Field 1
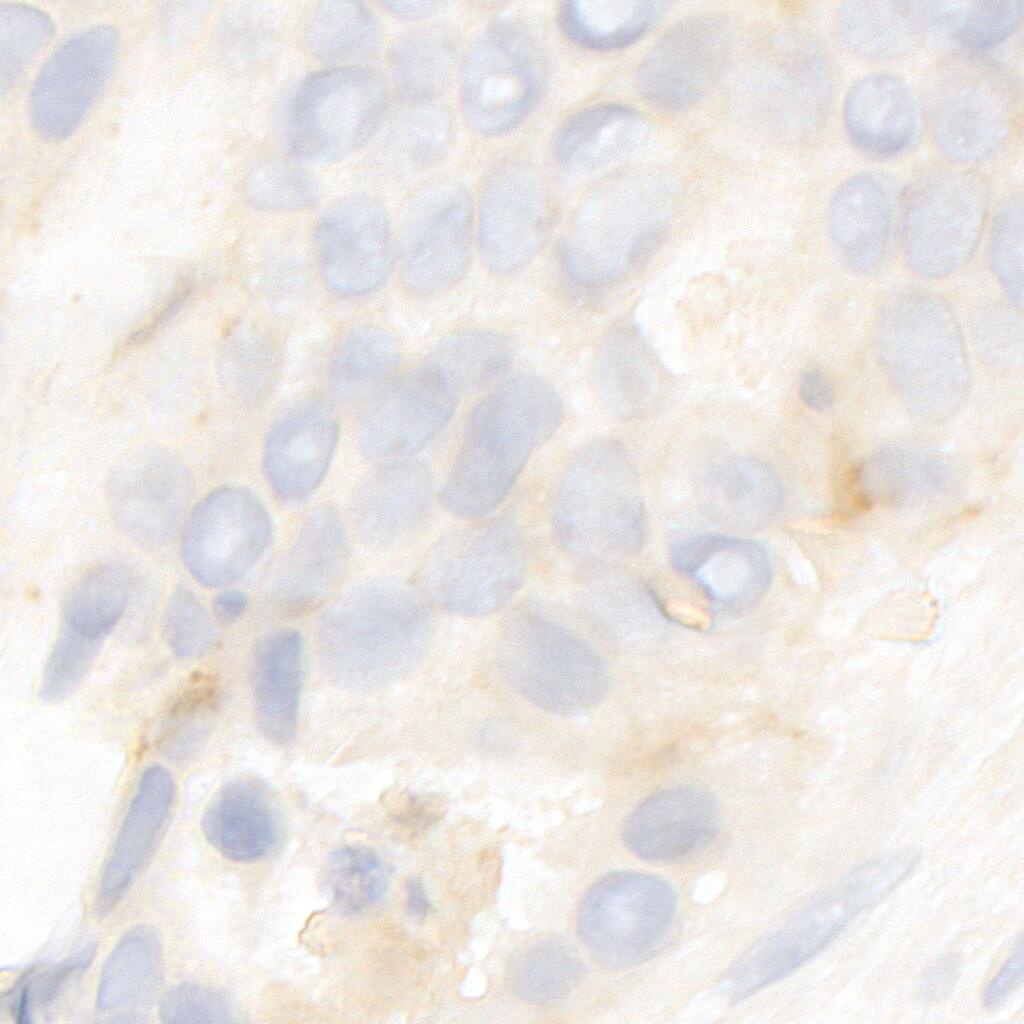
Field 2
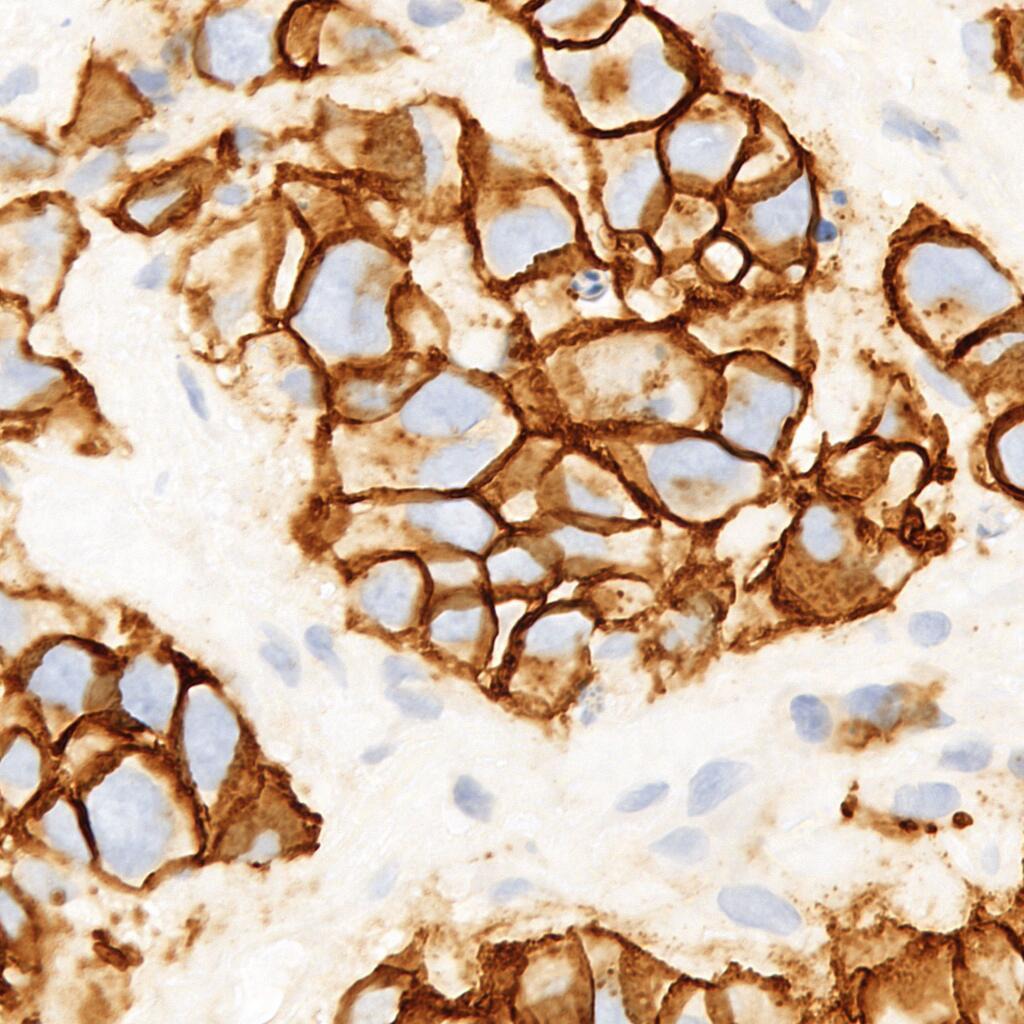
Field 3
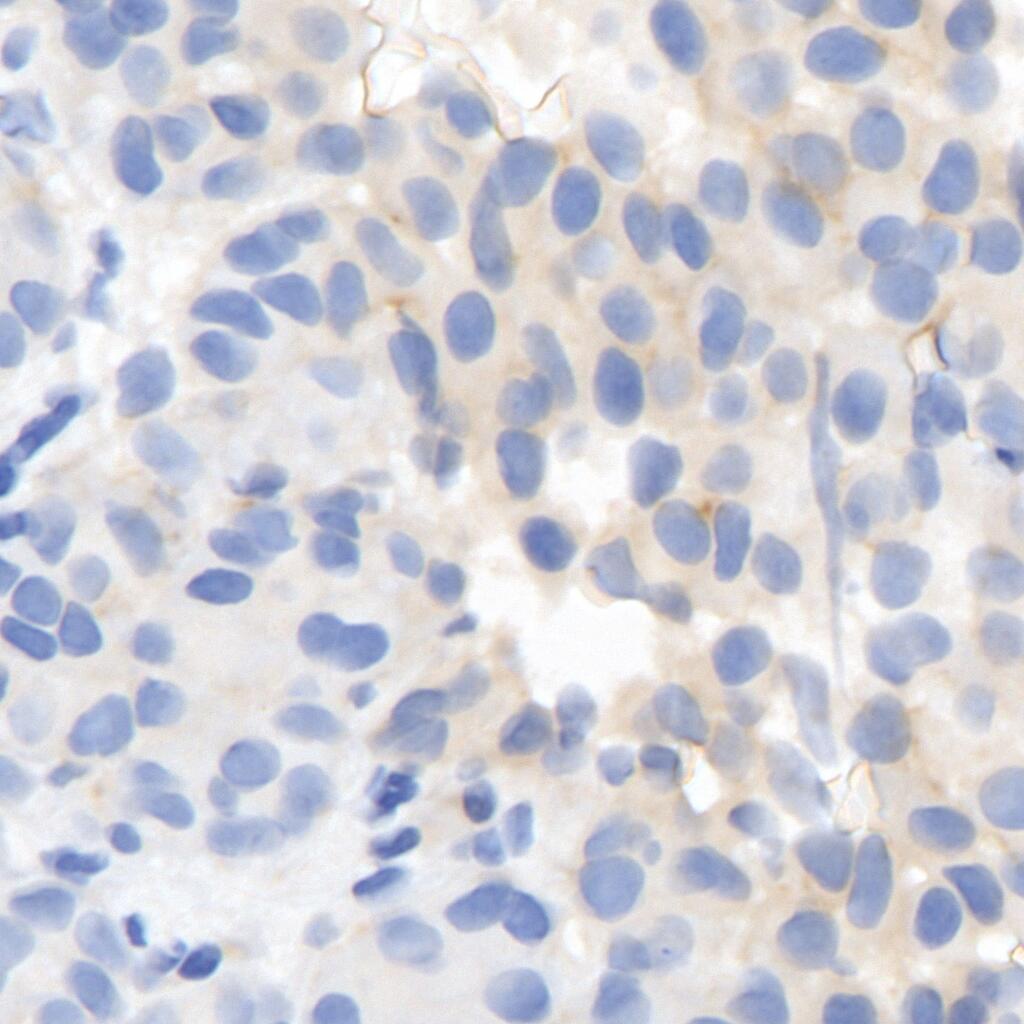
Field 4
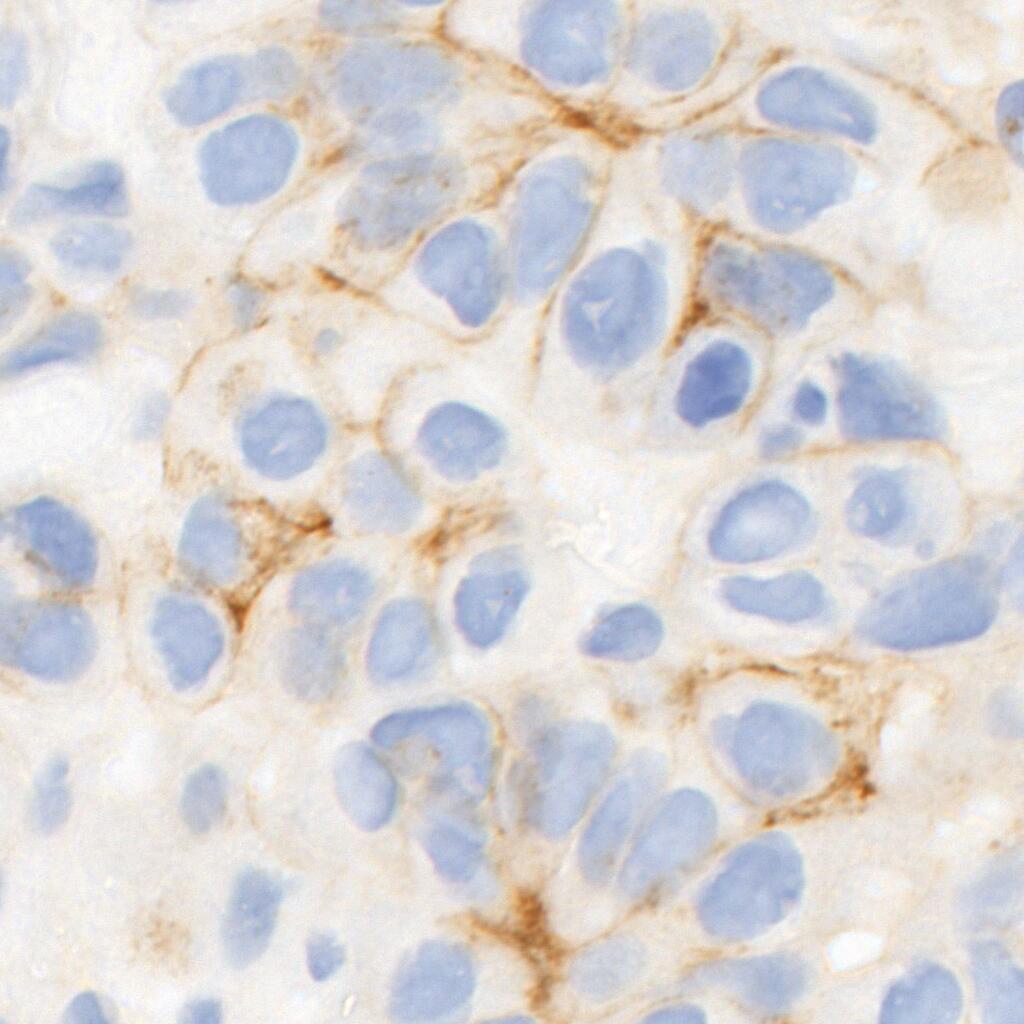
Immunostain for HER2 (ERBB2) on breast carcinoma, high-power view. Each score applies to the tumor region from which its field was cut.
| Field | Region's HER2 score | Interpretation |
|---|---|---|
| 1 | 0 | negative |
| 2 | 3+ | positive |
| 3 | 0 | negative |
| 4 | 1+ | negative |